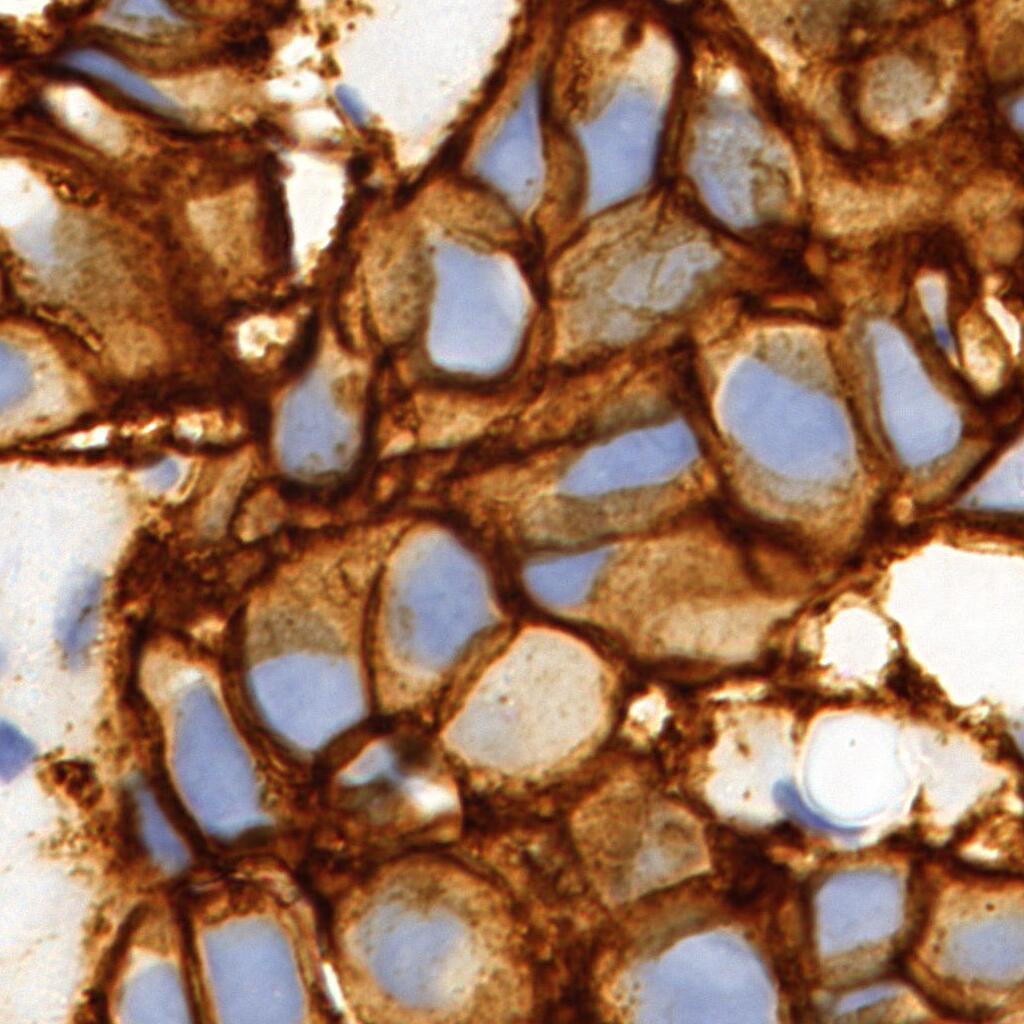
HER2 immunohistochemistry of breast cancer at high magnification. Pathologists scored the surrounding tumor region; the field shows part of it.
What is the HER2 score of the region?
HER2 score of the region: 3+, positive.